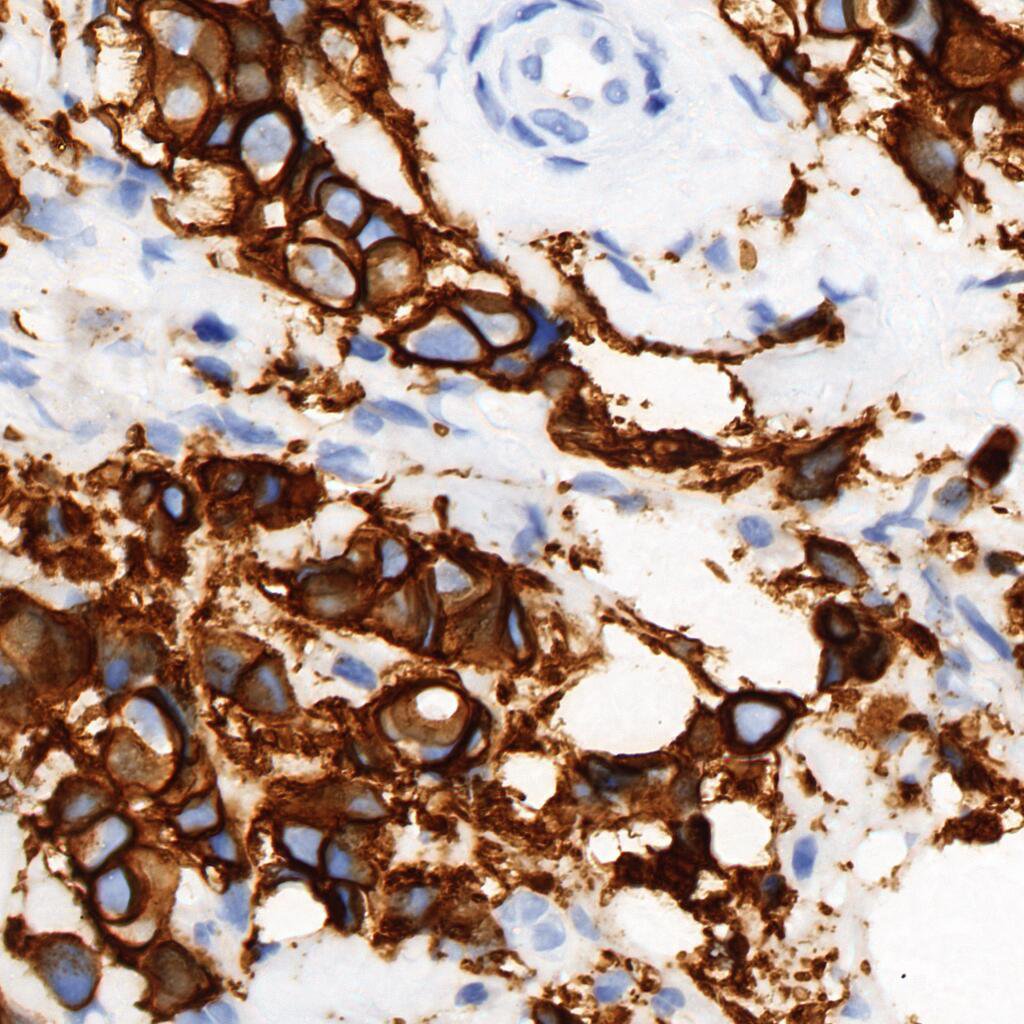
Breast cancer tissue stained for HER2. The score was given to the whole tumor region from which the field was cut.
HER2 score of the region: 3+
Interpretation: positive